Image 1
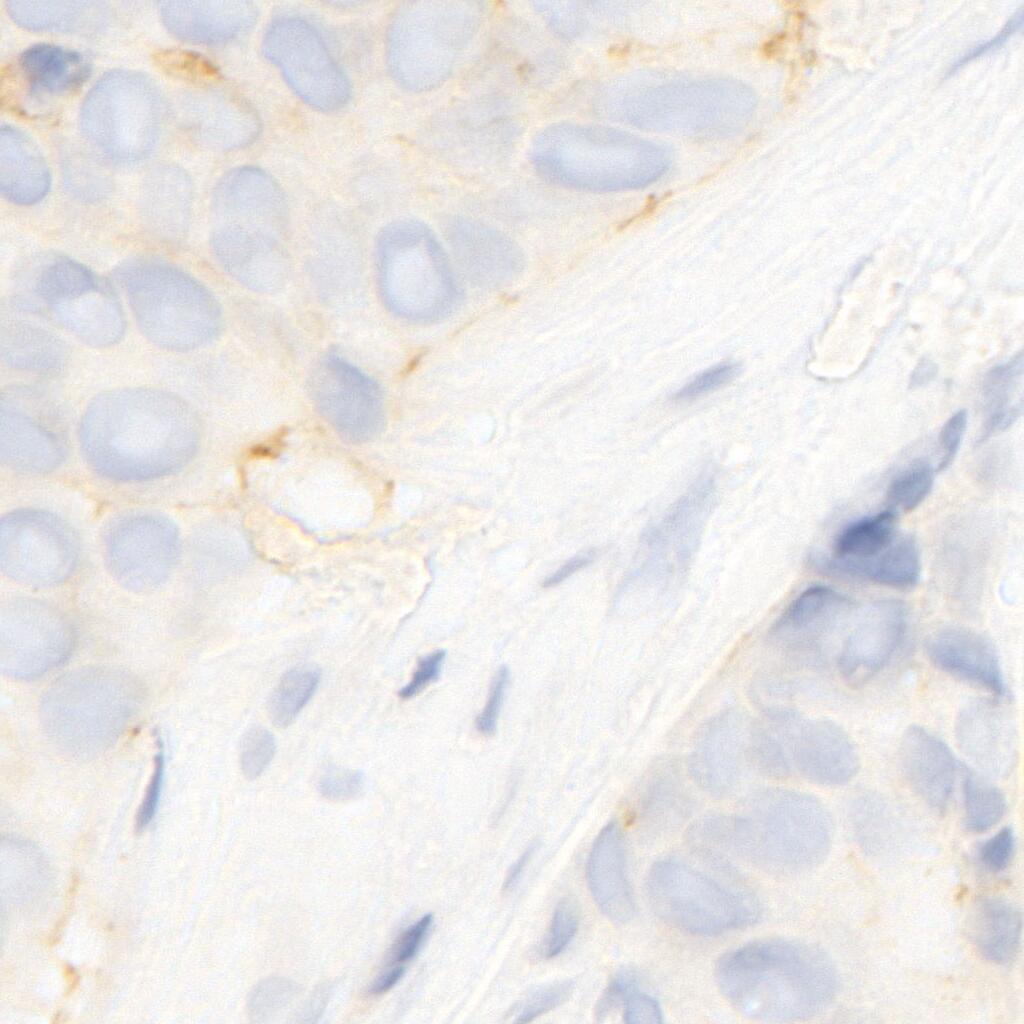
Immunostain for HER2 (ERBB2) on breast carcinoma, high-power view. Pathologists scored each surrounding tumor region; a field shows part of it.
IHC score of the tumor region: 0
Interpretation: negative
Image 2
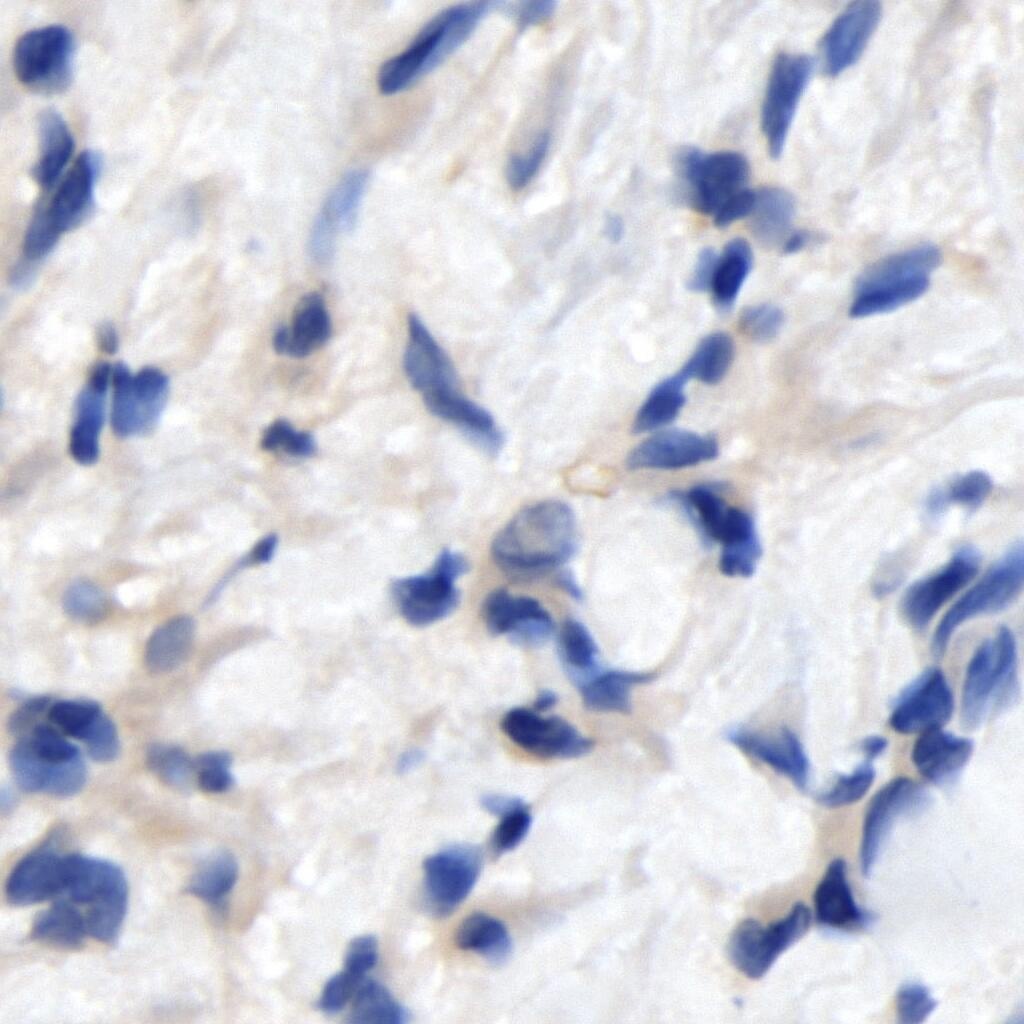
Region's HER2 IHC score: 0
Interpretation: negative
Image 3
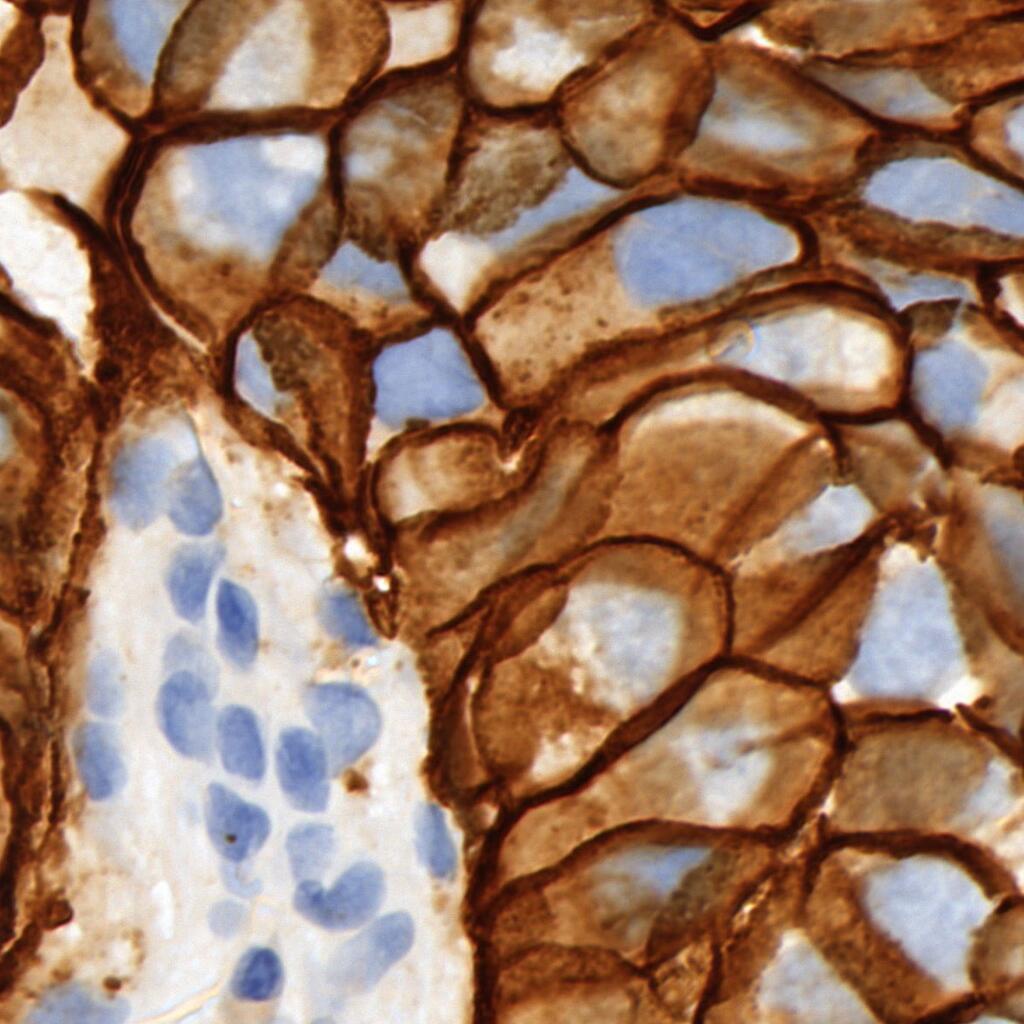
Region's HER2 IHC score: 3+
Interpretation: positive